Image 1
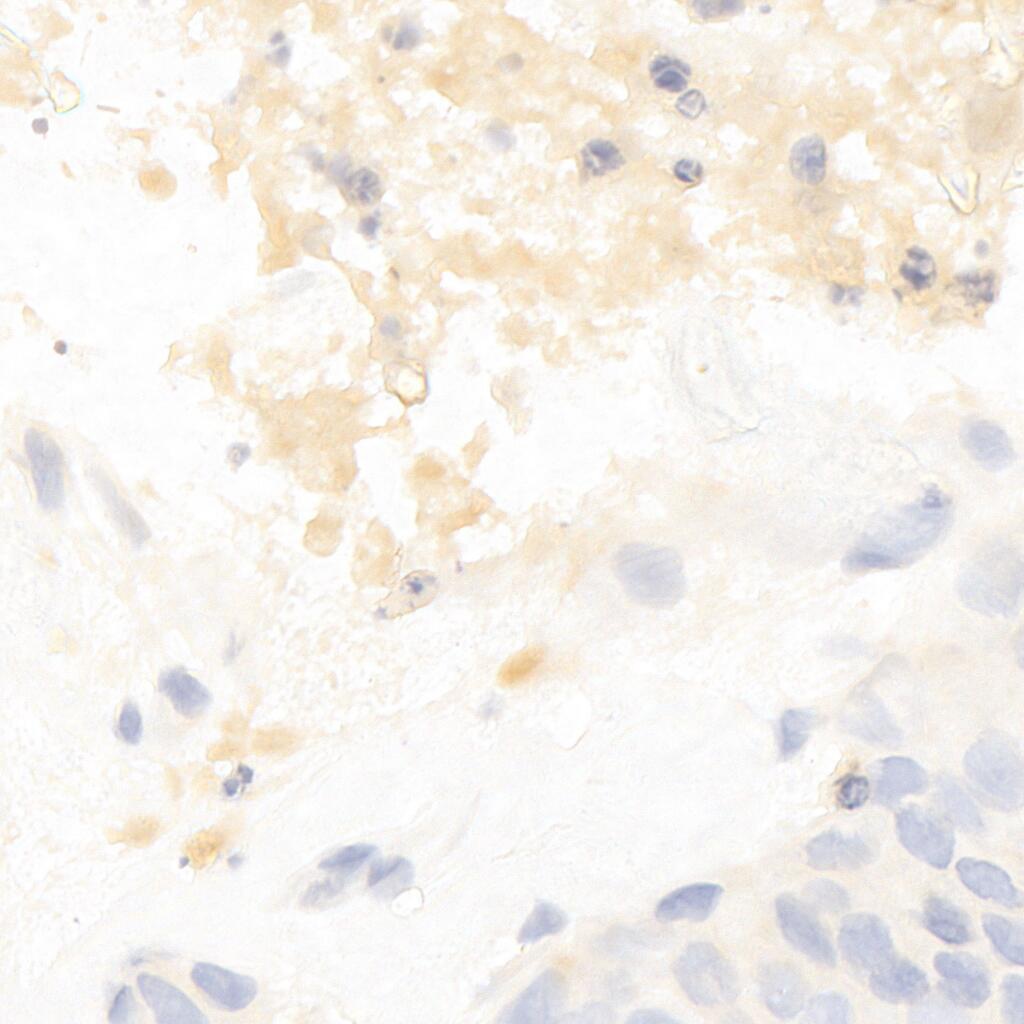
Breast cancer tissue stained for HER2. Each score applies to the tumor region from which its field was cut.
{"region_her2_ihc_score": "0", "interpretation": "negative"}
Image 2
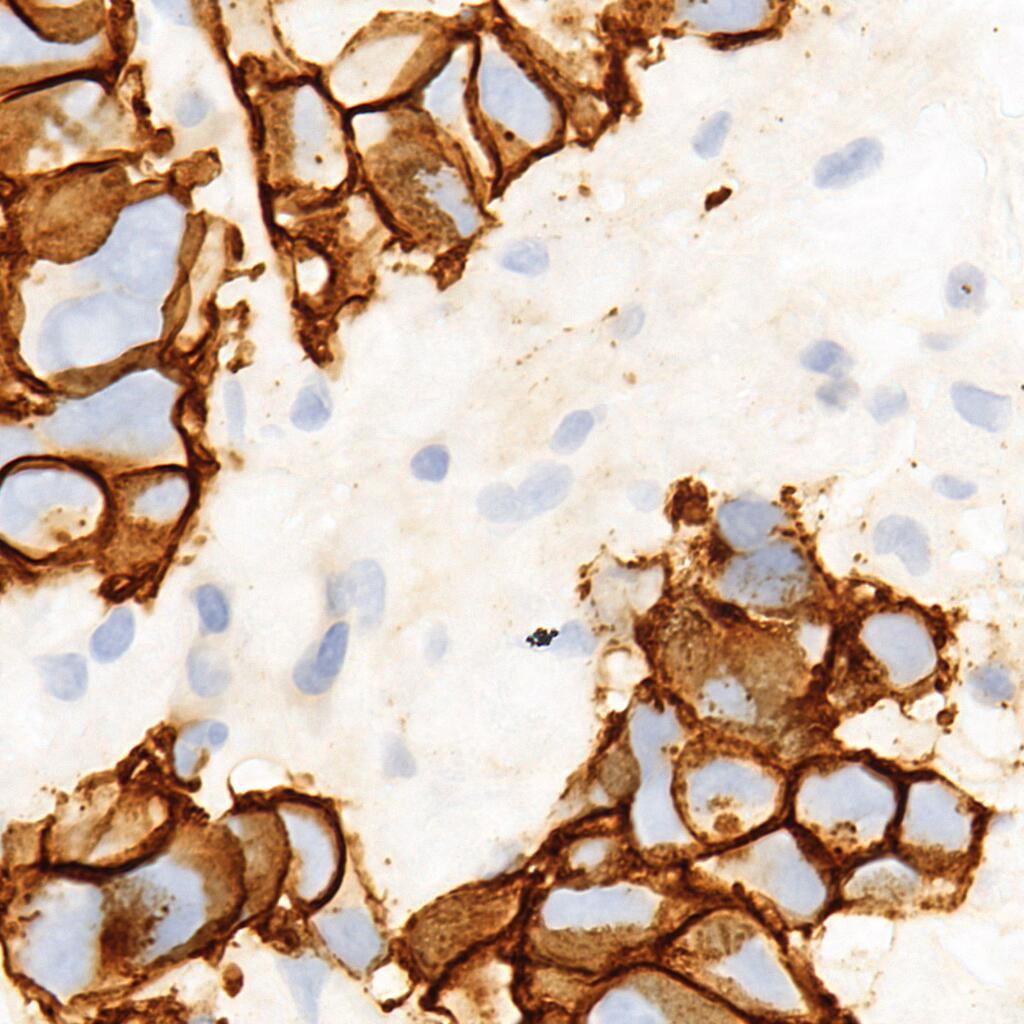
{"region_her2_score": "3+", "interpretation": "positive"}